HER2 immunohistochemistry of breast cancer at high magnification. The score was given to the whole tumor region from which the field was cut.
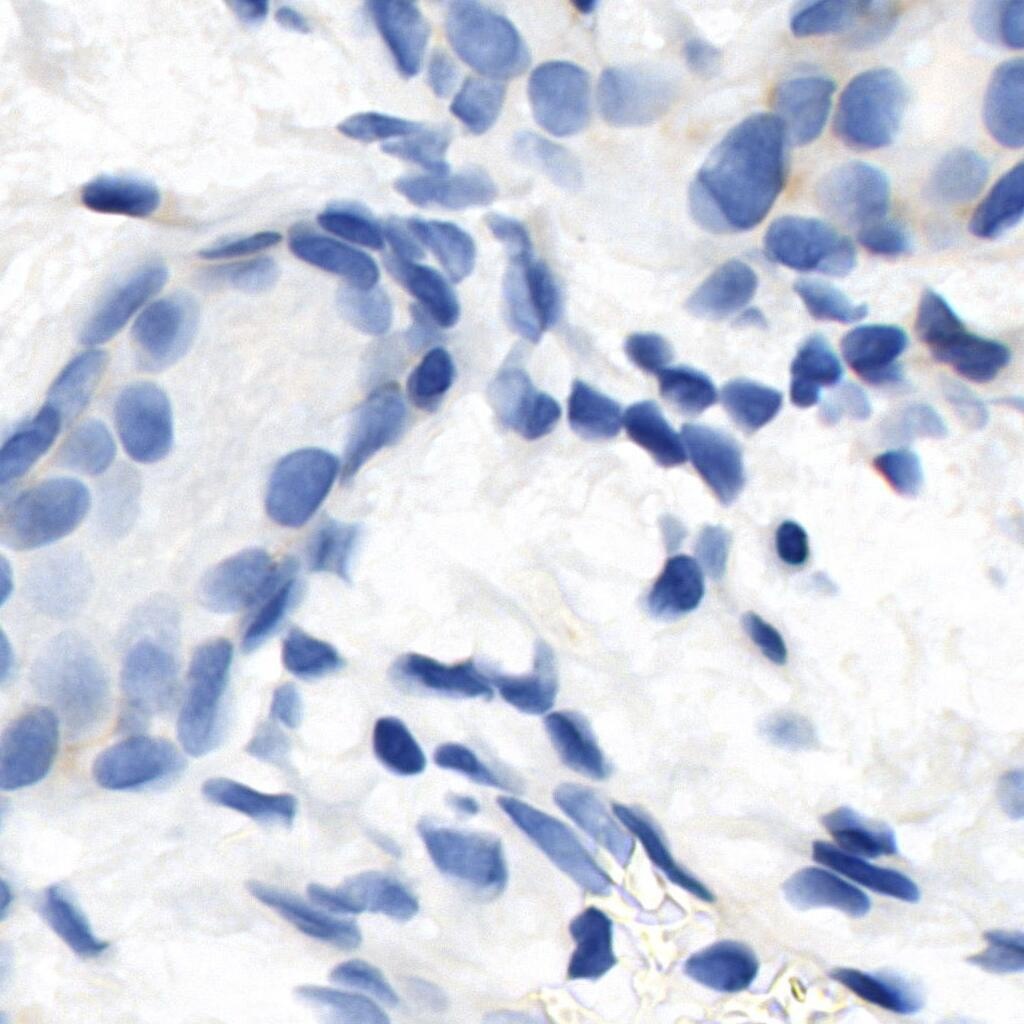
HER2 score of the region: 0
Interpretation: negative